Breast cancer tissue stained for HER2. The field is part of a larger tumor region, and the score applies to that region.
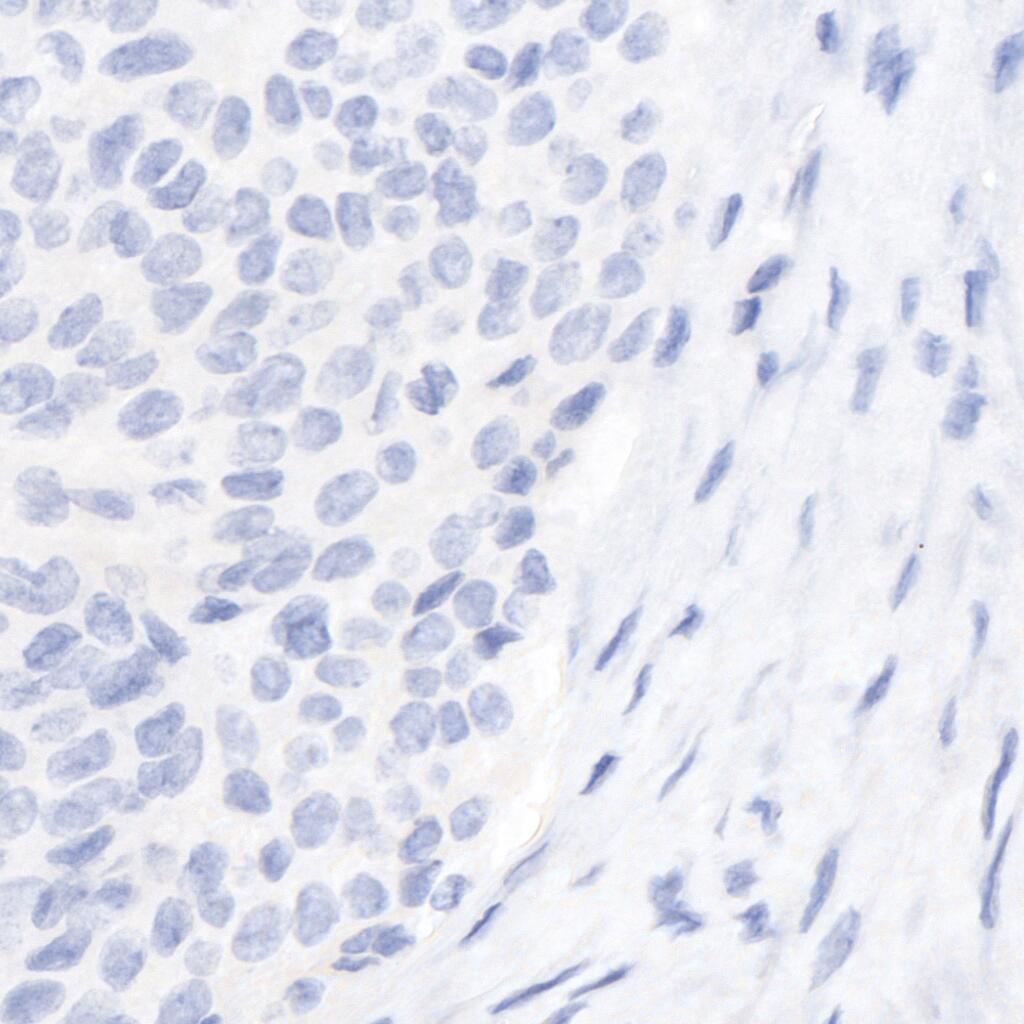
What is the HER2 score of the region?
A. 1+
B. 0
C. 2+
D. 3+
B. 0